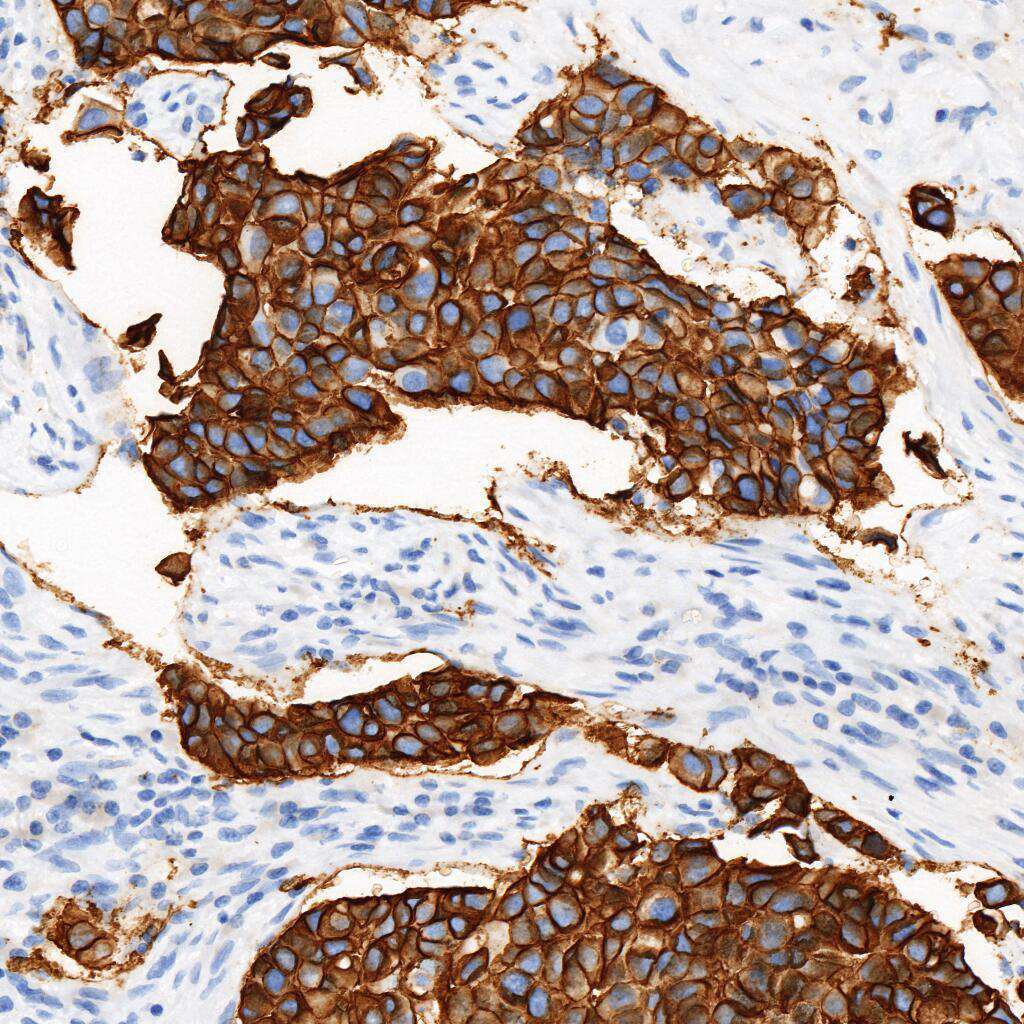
Immunostain for HER2 (ERBB2) on breast carcinoma, high-power view.
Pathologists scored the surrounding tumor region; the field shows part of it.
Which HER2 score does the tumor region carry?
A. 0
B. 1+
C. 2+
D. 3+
D. 3+